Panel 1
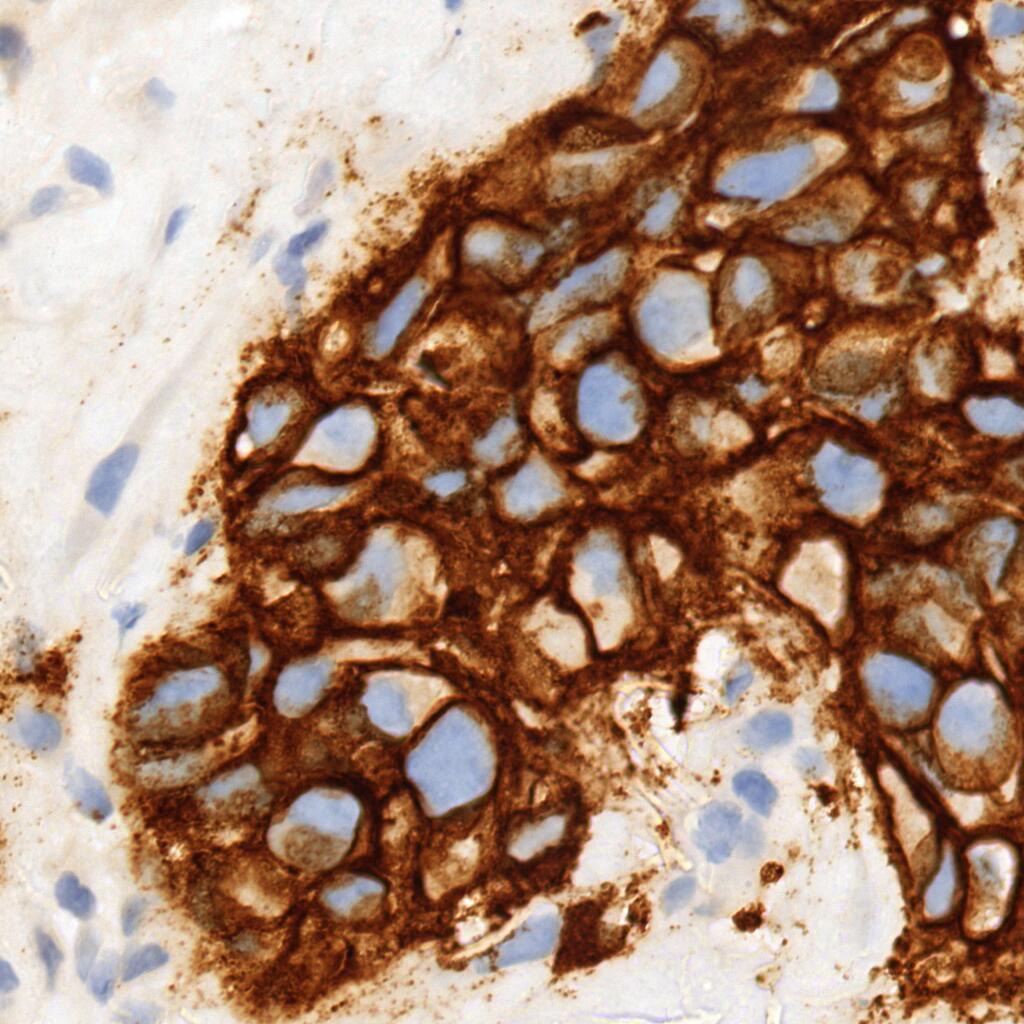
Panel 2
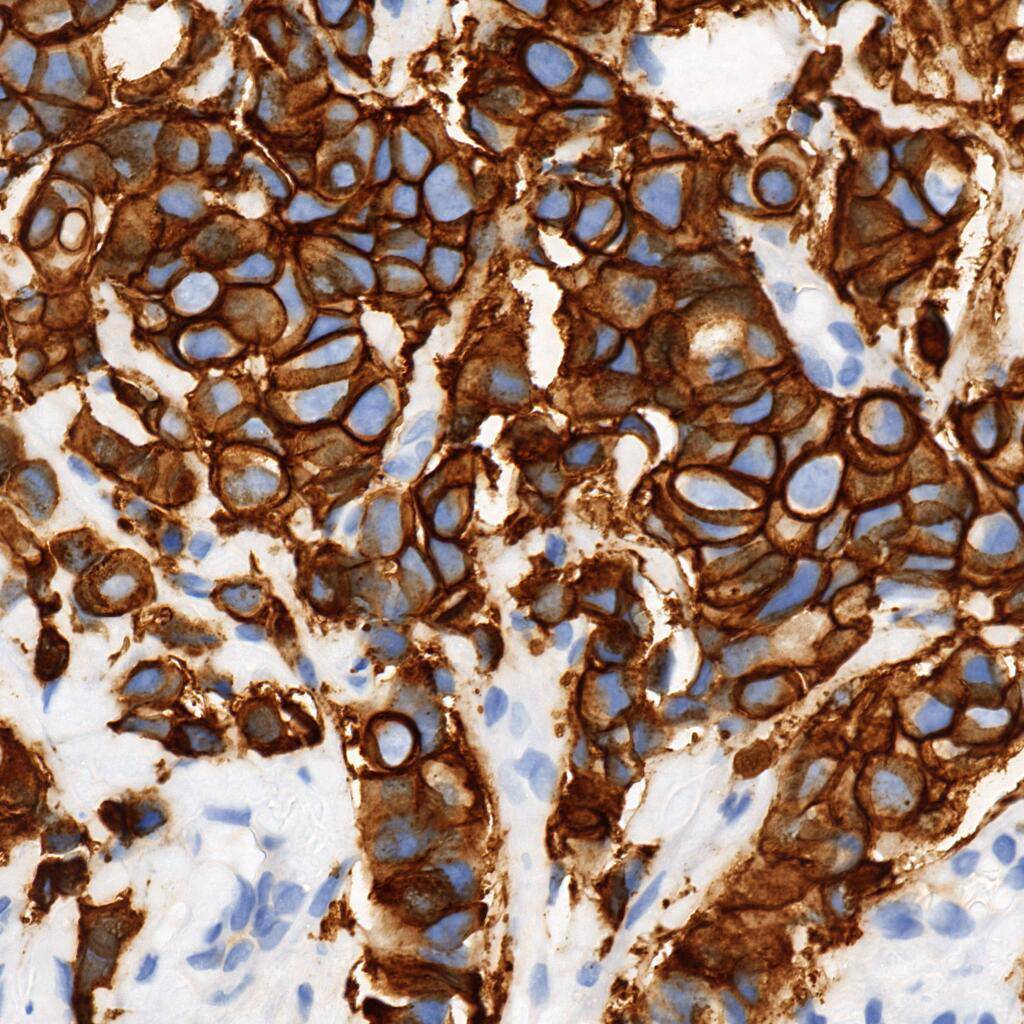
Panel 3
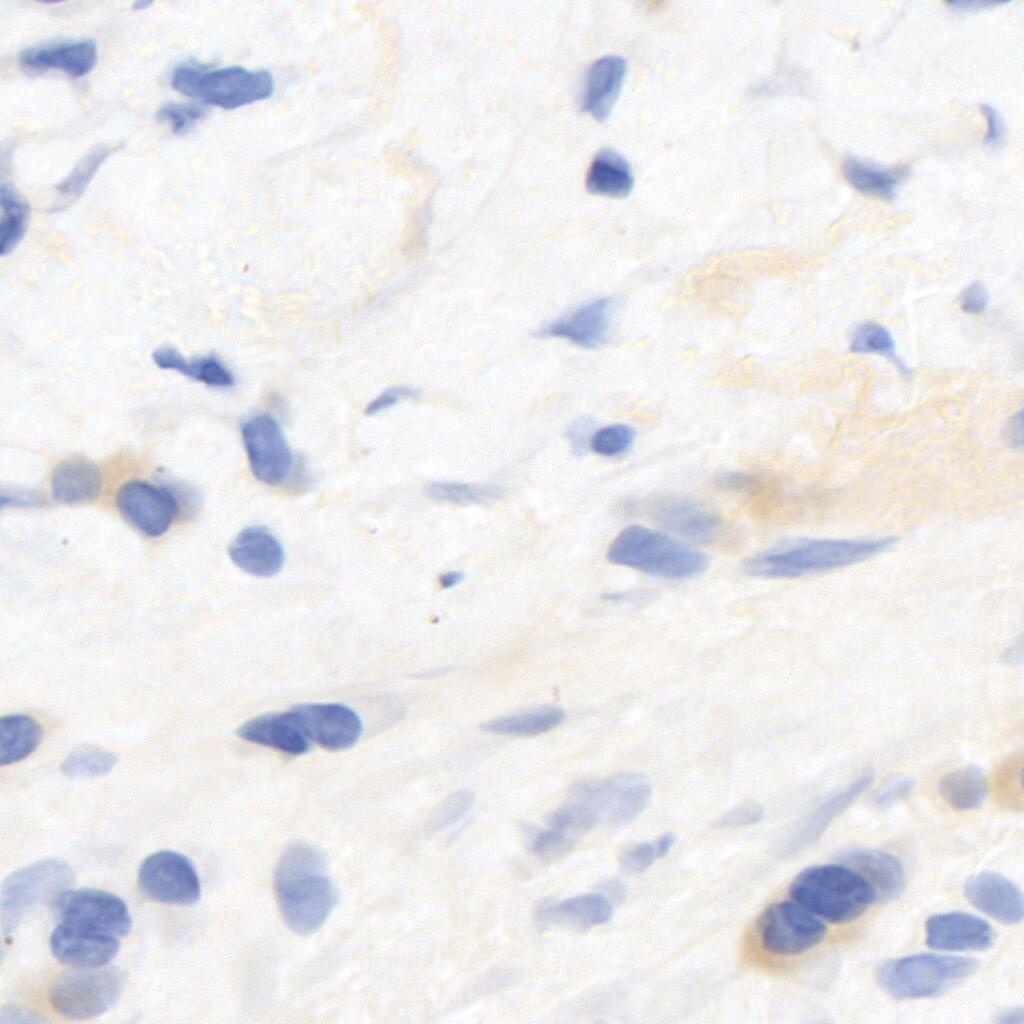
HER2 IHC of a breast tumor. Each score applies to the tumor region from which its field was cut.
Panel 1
The region is positive for HER2 by immunohistochemistry (score 3+).
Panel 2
Region's HER2 IHC score: 3+, positive.
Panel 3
The region scores 0, which is negative.